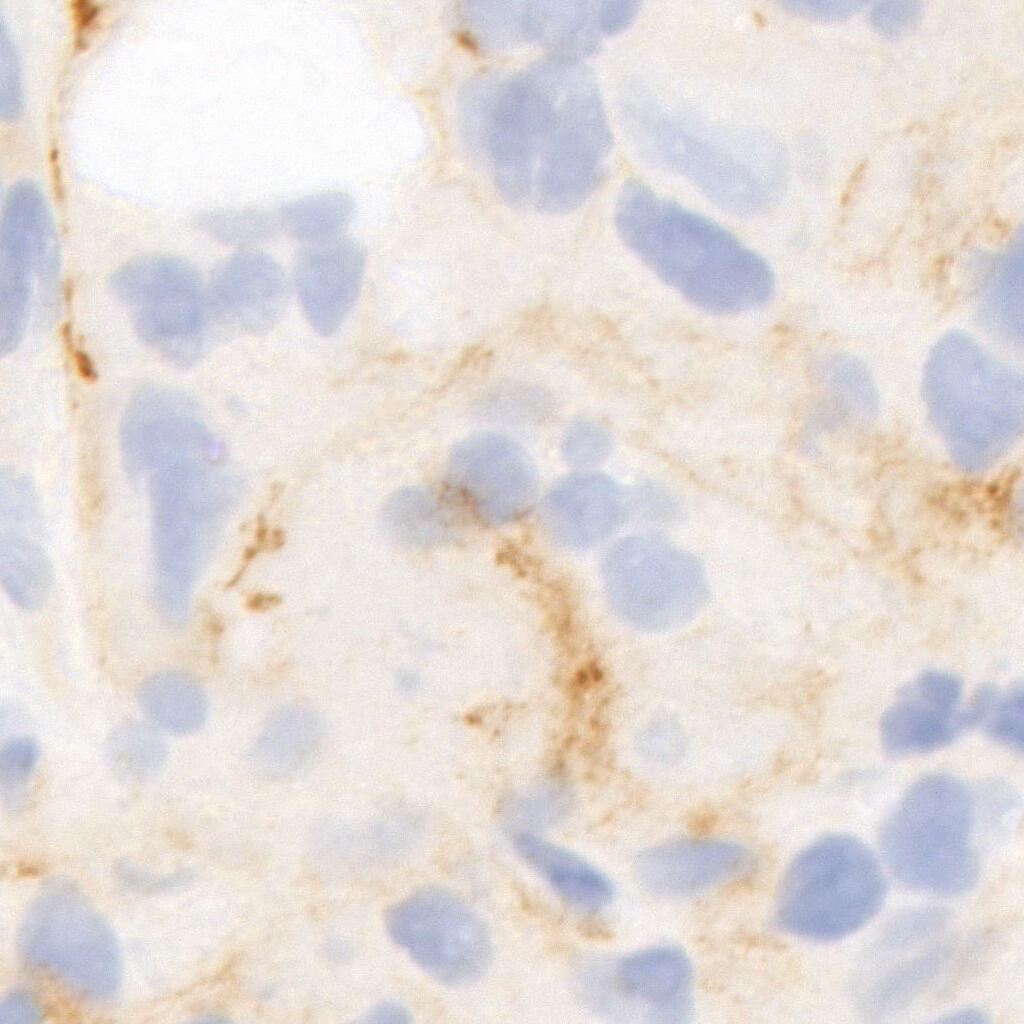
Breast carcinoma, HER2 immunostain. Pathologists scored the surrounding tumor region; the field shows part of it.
IHC score of the tumor region: 1+, negative.